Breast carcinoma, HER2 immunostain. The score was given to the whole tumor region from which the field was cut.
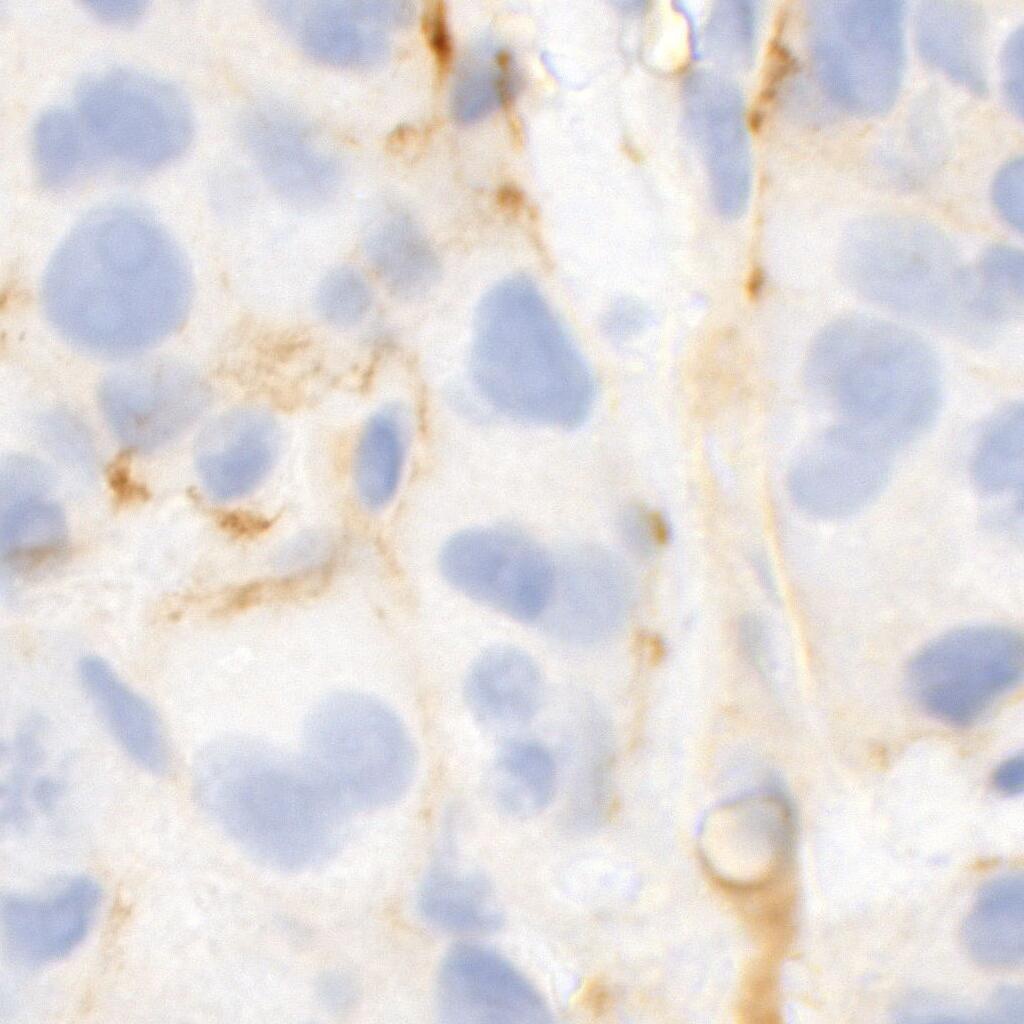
HER2 score of the region: 1+
Interpretation: negative